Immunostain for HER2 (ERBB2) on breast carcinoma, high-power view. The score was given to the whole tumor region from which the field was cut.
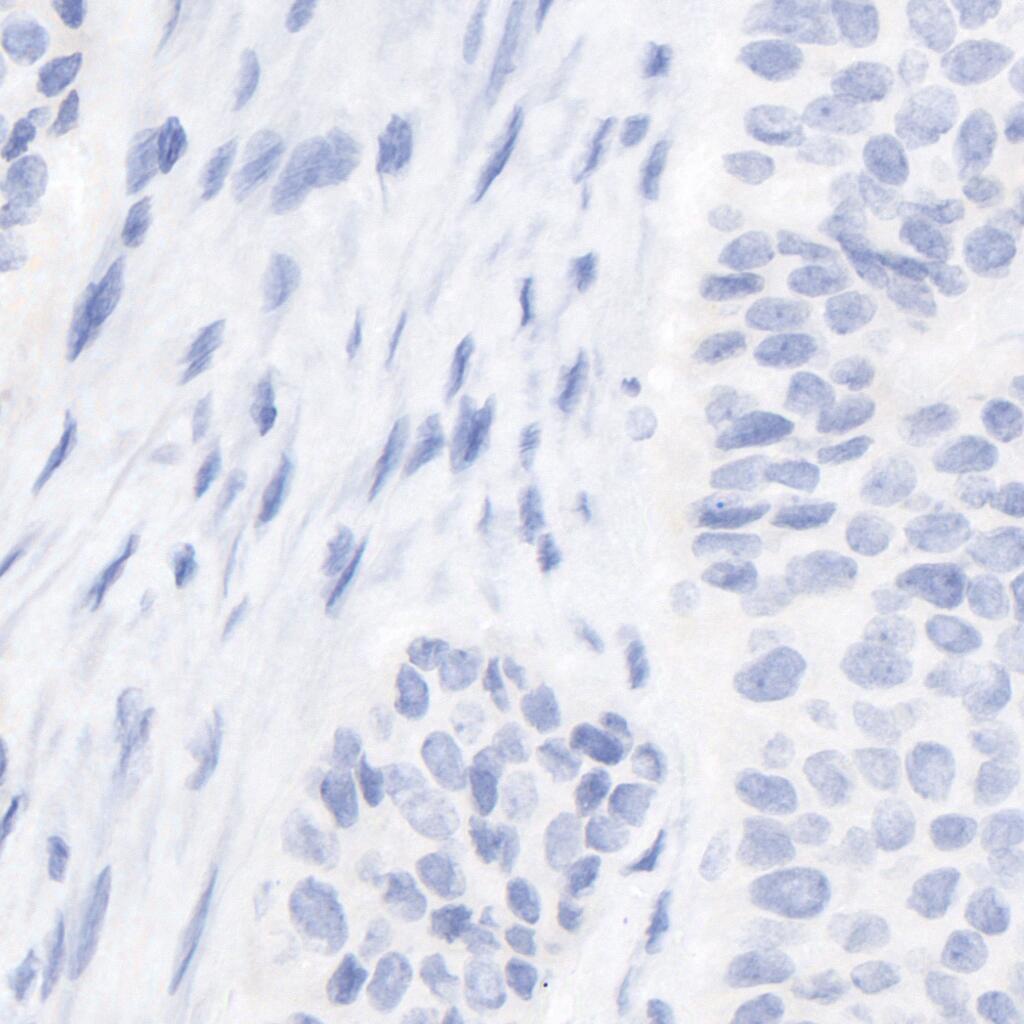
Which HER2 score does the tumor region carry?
The region is negative for HER2 by immunohistochemistry (score 0).